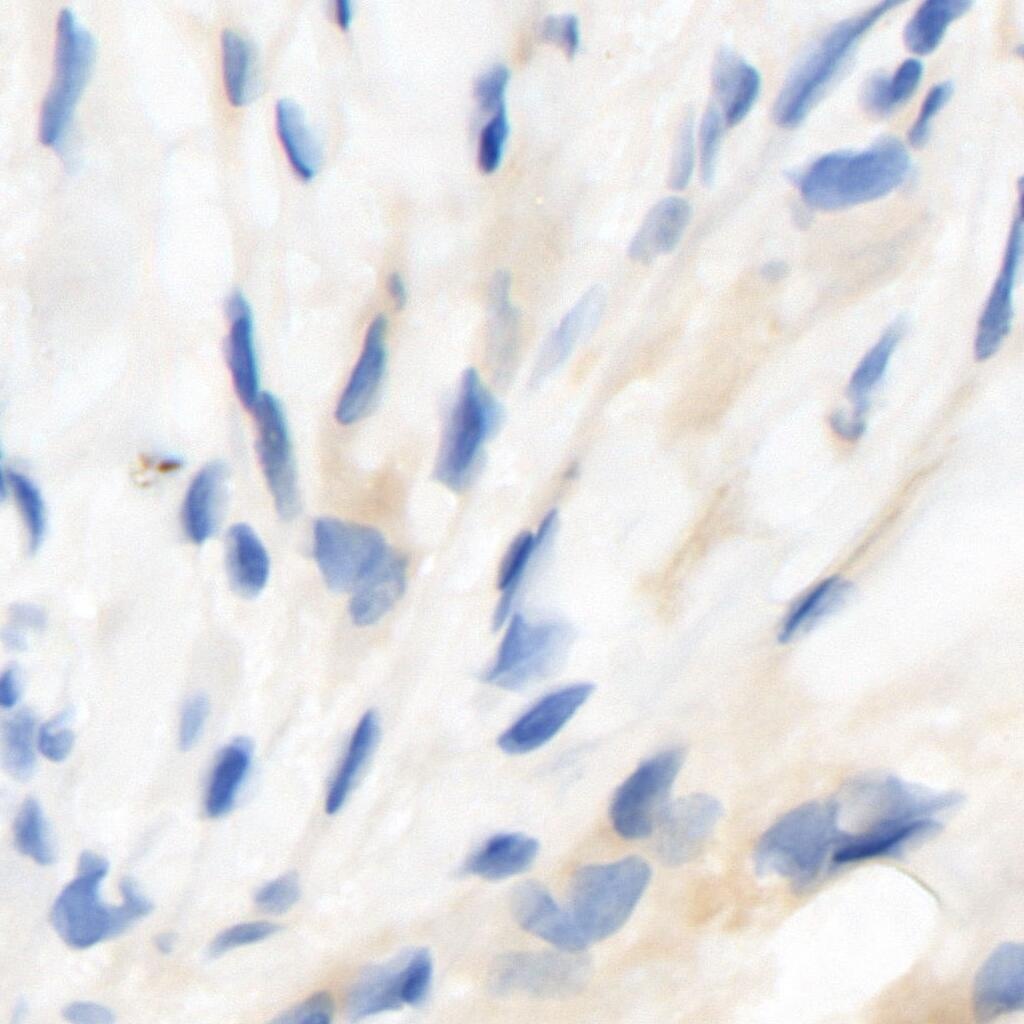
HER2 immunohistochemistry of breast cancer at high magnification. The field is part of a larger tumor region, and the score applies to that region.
{"region_her2_score": "0", "interpretation": "negative"}